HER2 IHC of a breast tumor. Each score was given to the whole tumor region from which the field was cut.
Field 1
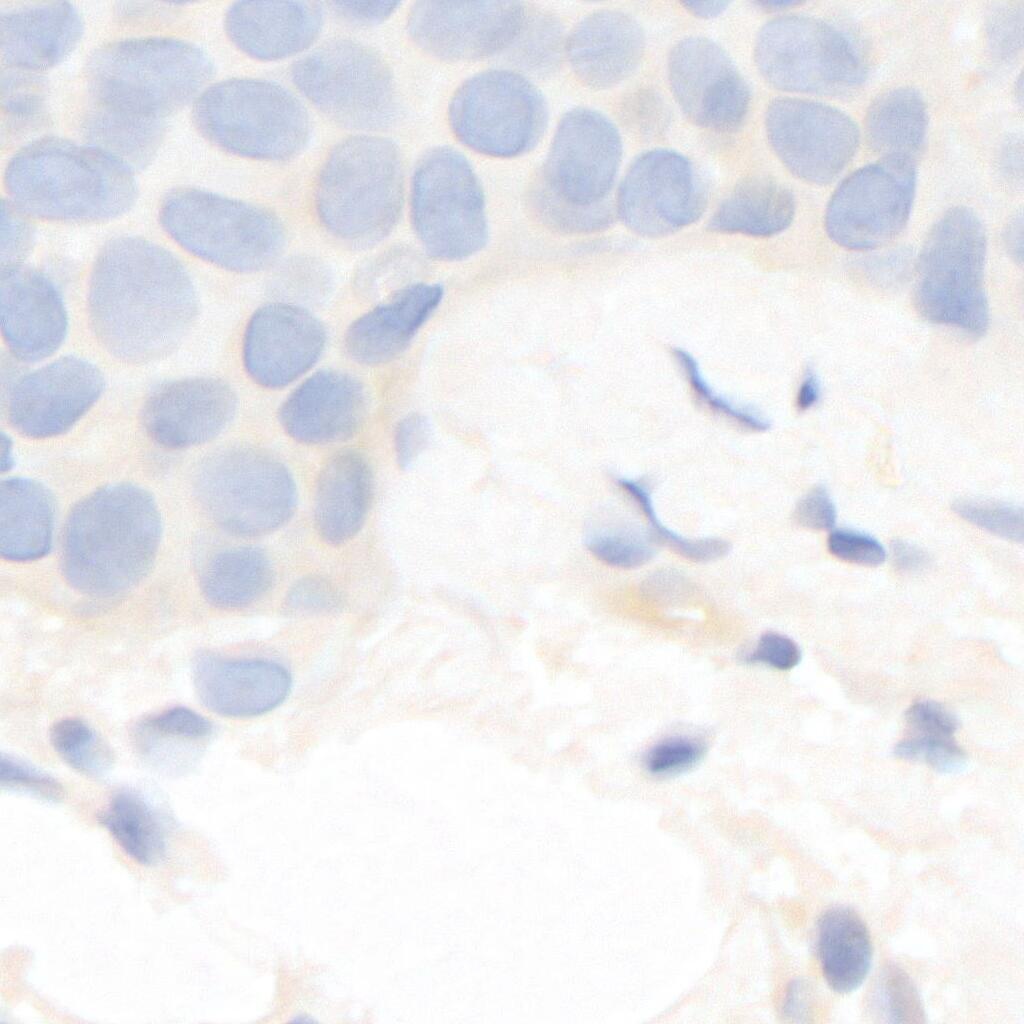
{"region_her2_score": "0", "interpretation": "negative"}
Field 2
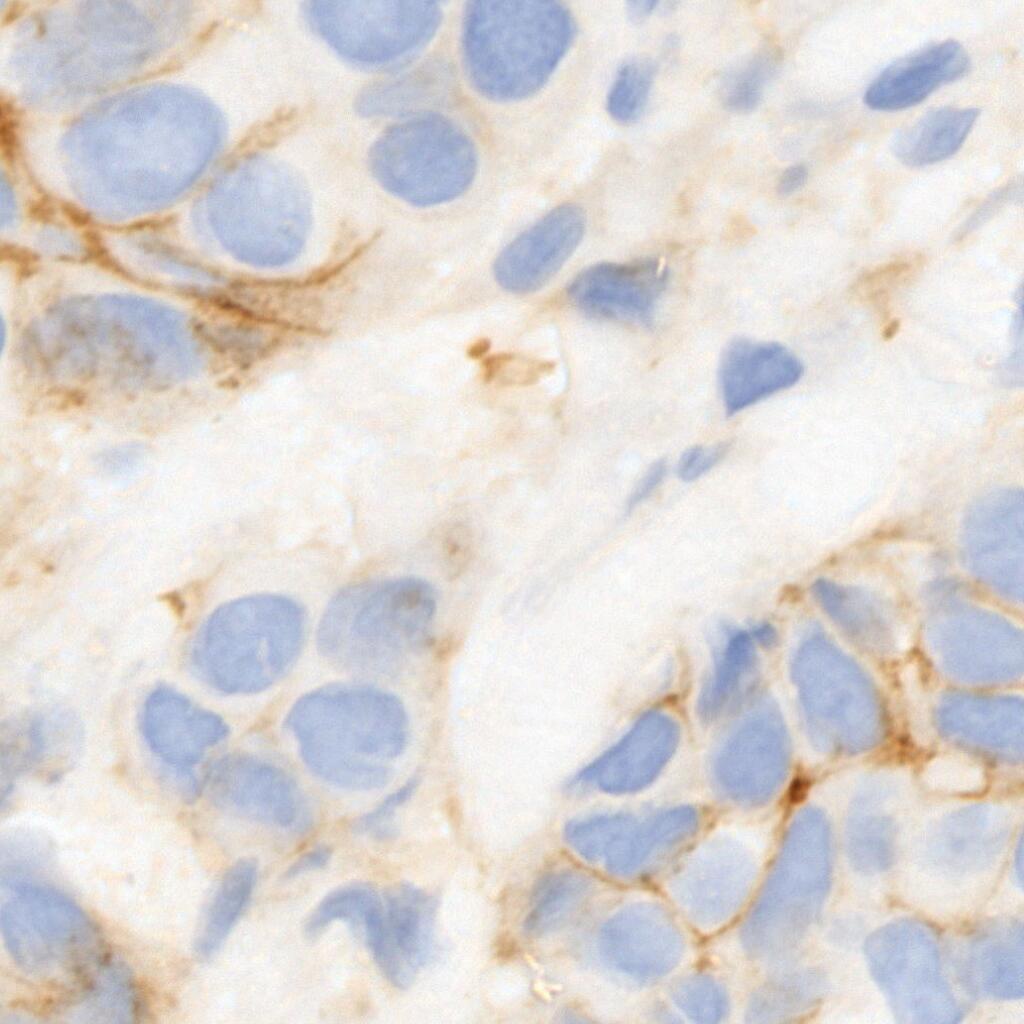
{"region_her2_score": "1+", "interpretation": "negative"}